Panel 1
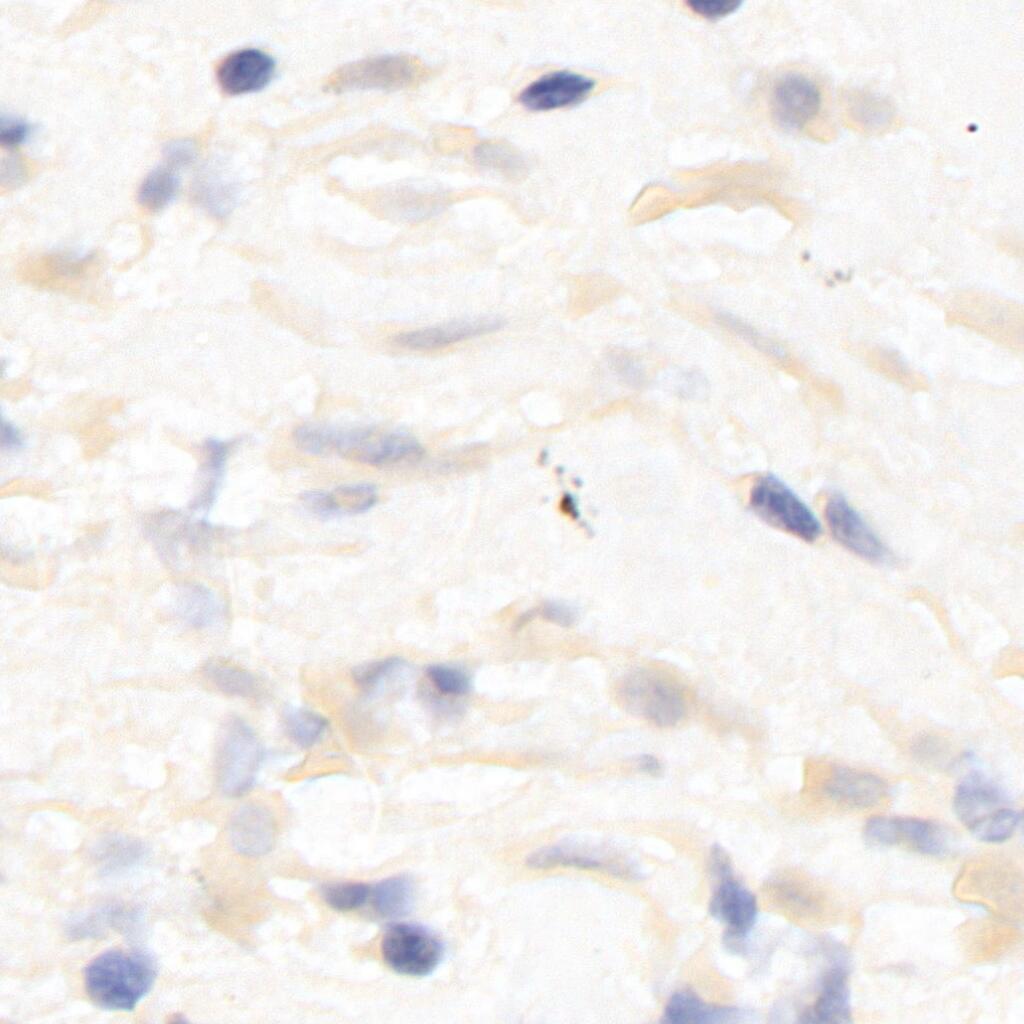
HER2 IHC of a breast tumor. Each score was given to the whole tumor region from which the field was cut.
Region's HER2 IHC score: 0
Interpretation: negative
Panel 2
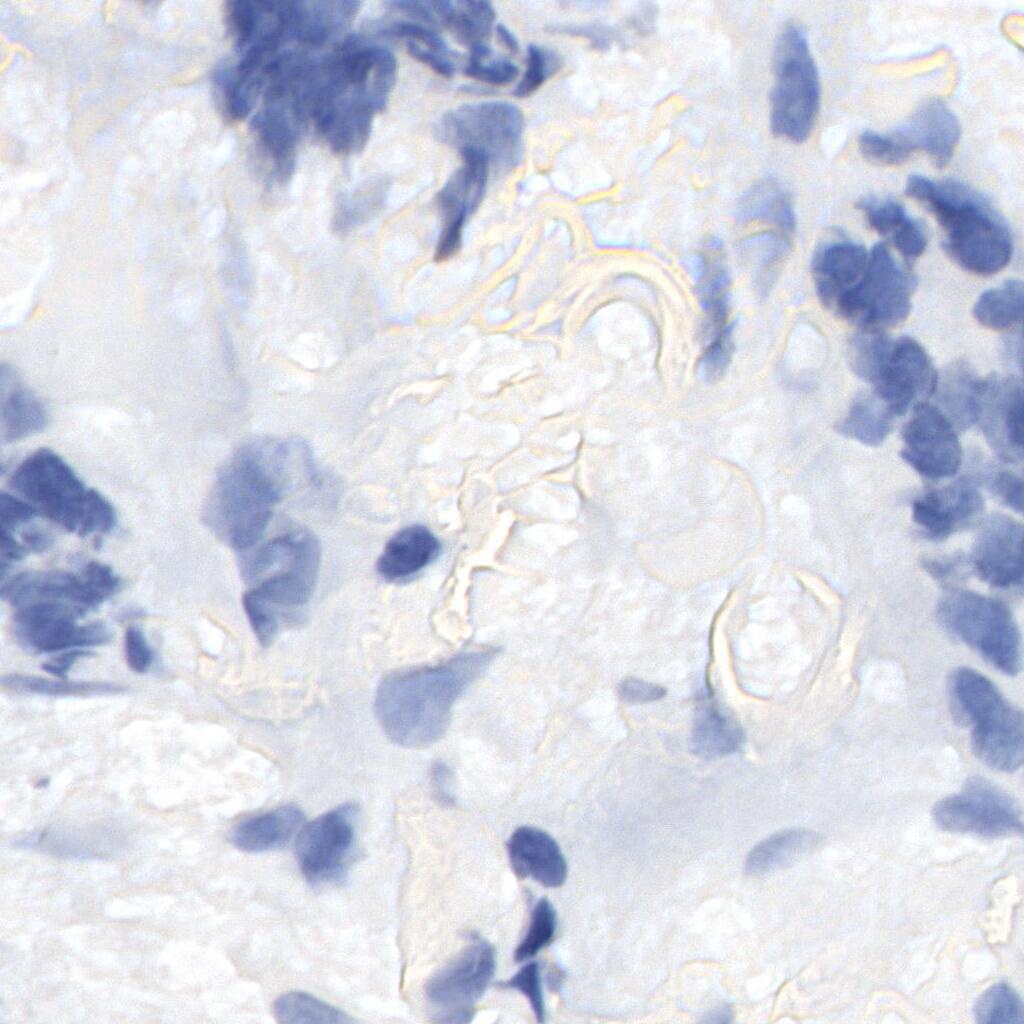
IHC score of the tumor region: 0
Interpretation: negative
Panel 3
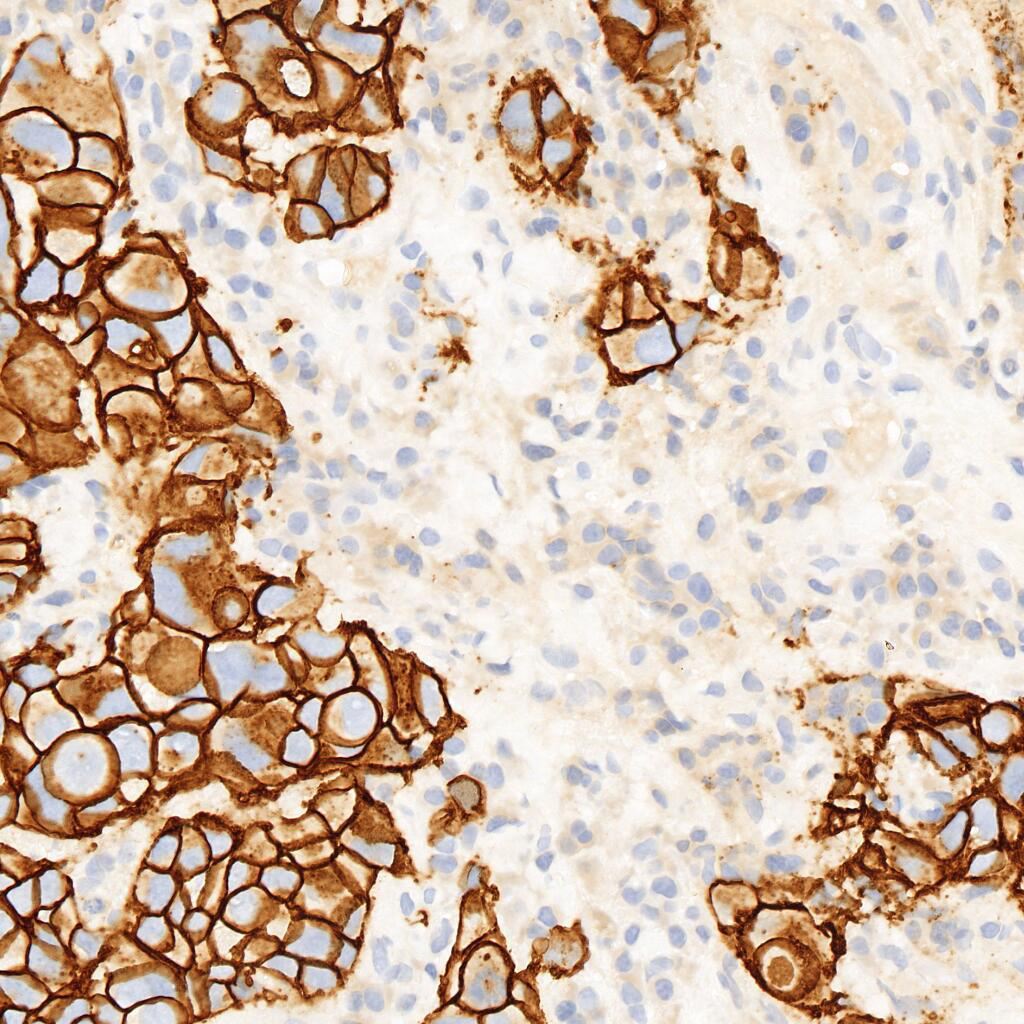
HER2 score of the region: 3+
Interpretation: positive